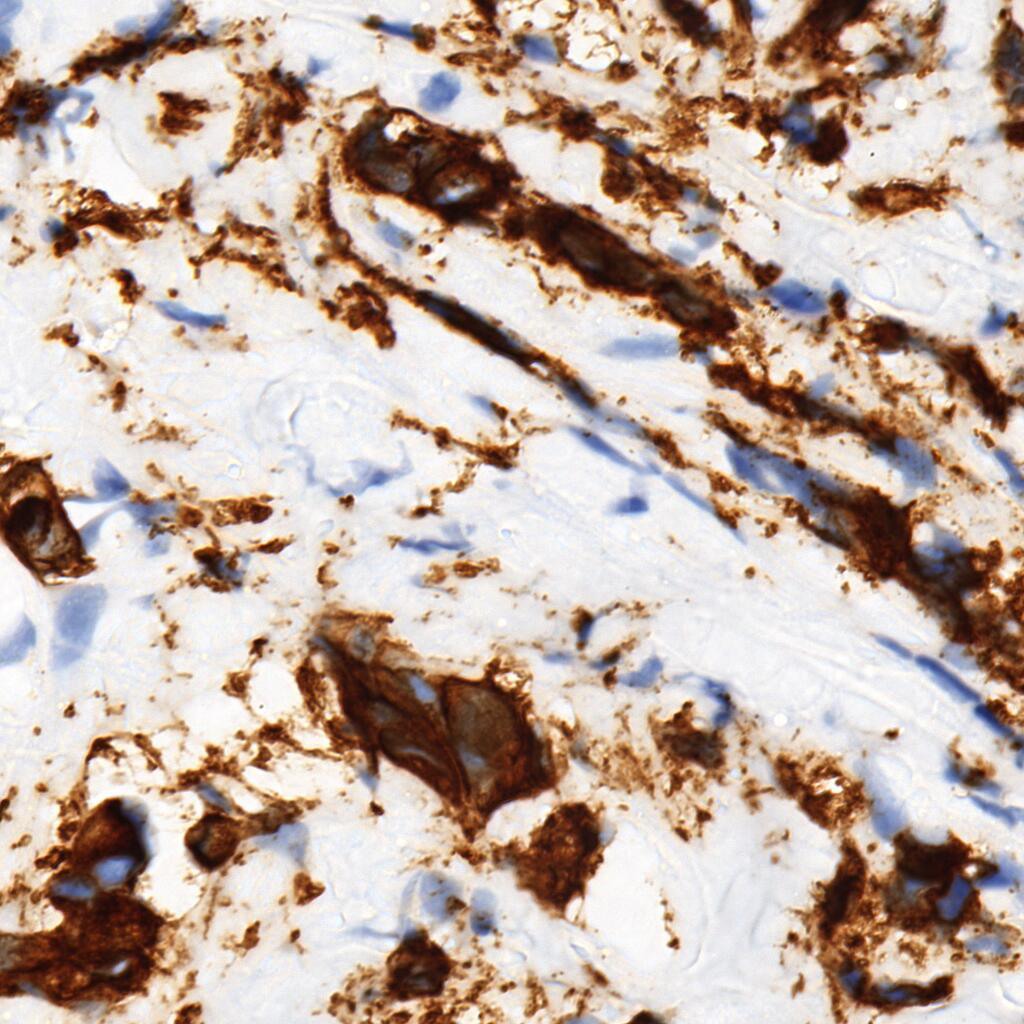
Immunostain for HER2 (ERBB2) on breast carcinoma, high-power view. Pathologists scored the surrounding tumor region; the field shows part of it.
IHC score of the tumor region: 3+
Interpretation: positive